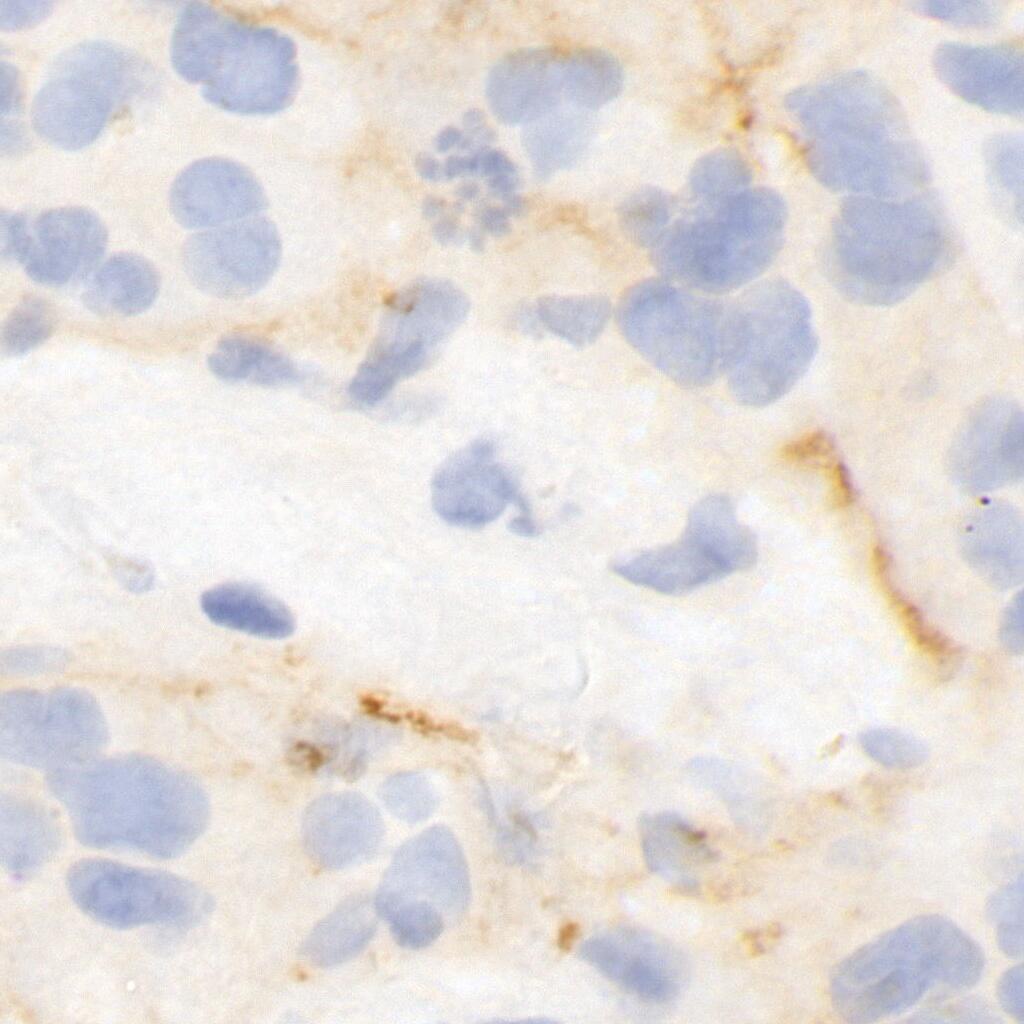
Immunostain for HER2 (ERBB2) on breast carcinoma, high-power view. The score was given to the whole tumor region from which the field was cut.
The region is negative for HER2 by immunohistochemistry (score 1+).